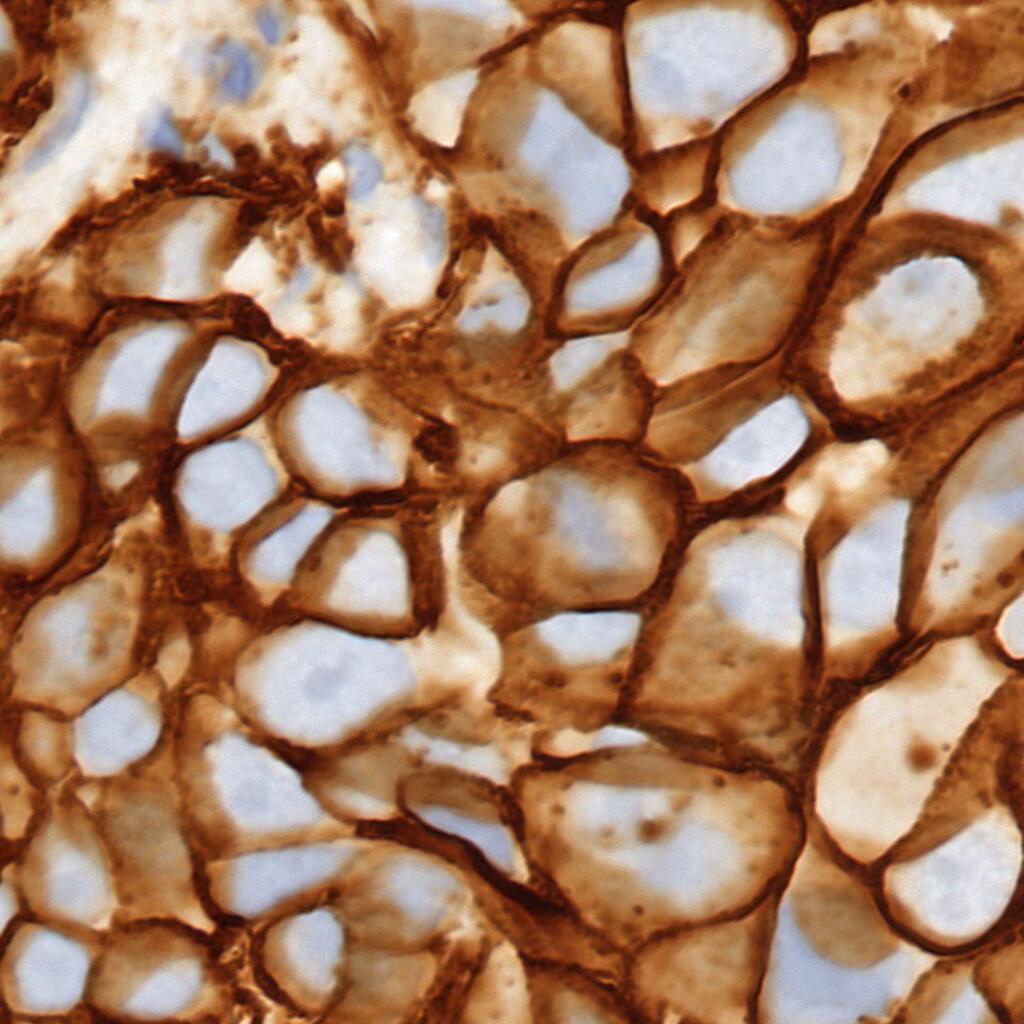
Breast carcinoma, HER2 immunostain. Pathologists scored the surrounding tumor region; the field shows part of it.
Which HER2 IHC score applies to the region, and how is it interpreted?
The region scores 3+, a score defined as intense, complete circumferential membrane staining in over 10% of tumor cells. The result is positive.